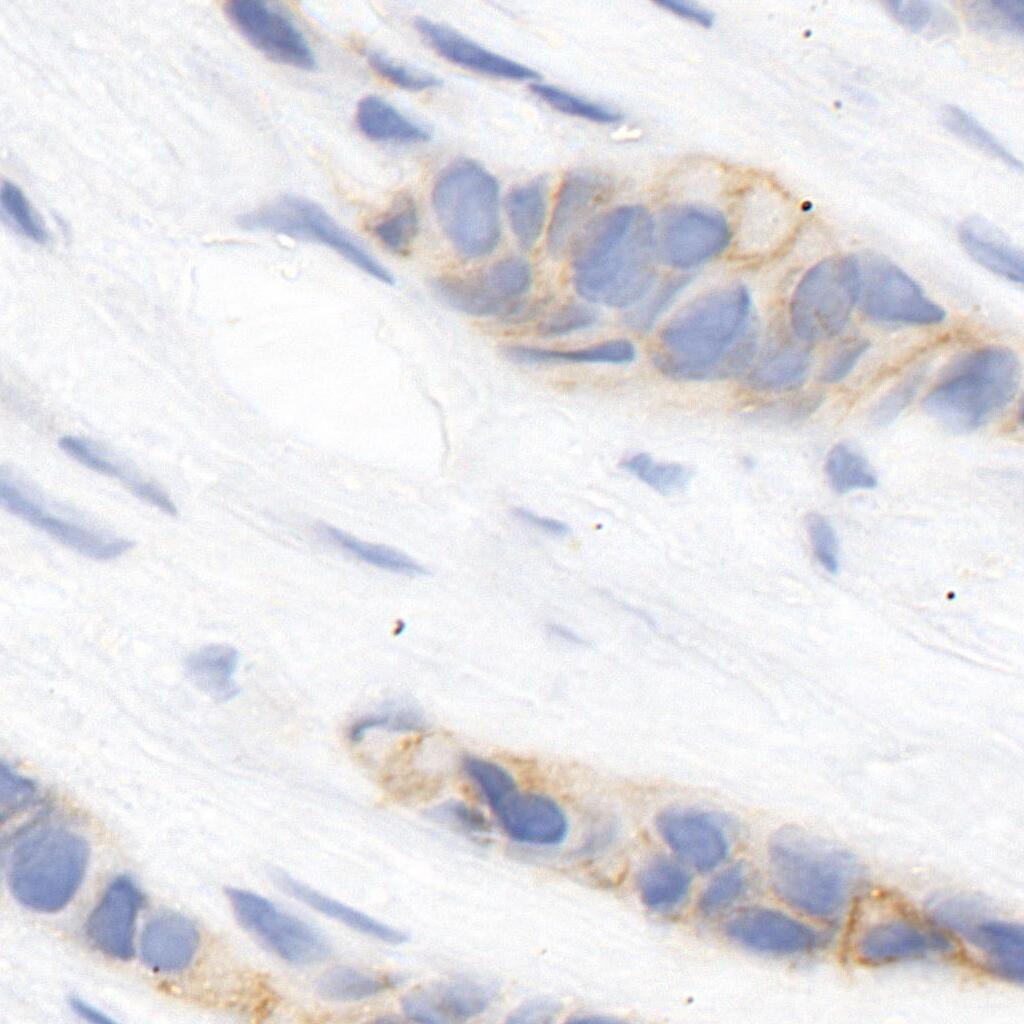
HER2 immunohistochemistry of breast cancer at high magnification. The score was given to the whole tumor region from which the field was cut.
HER2 score of the region: 1+
Interpretation: negative